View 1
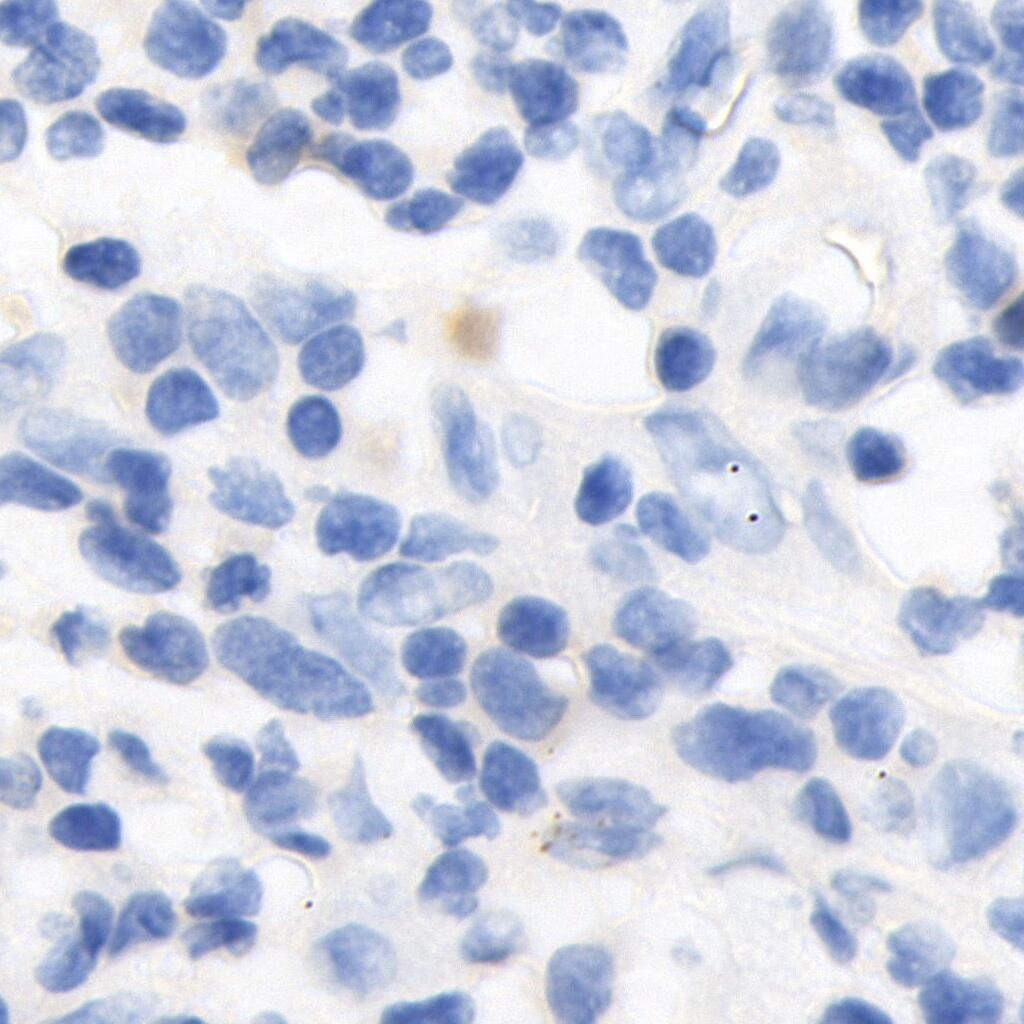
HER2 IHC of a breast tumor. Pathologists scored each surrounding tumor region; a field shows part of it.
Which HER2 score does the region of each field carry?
IHC score of the tumor region: 0 (negative).
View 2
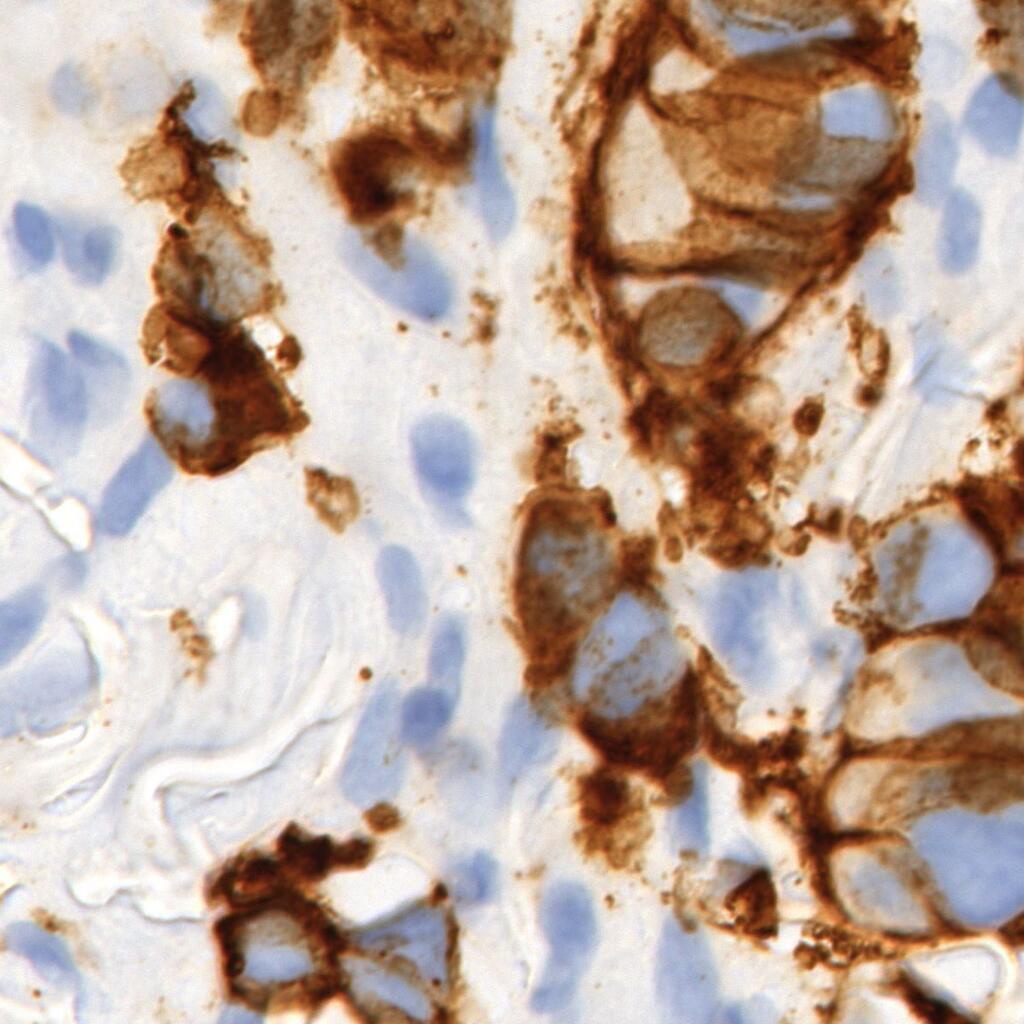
HER2 score of the region: 3+, positive. This score means strong, complete circumferential membrane staining in more than 10% of tumor cells.
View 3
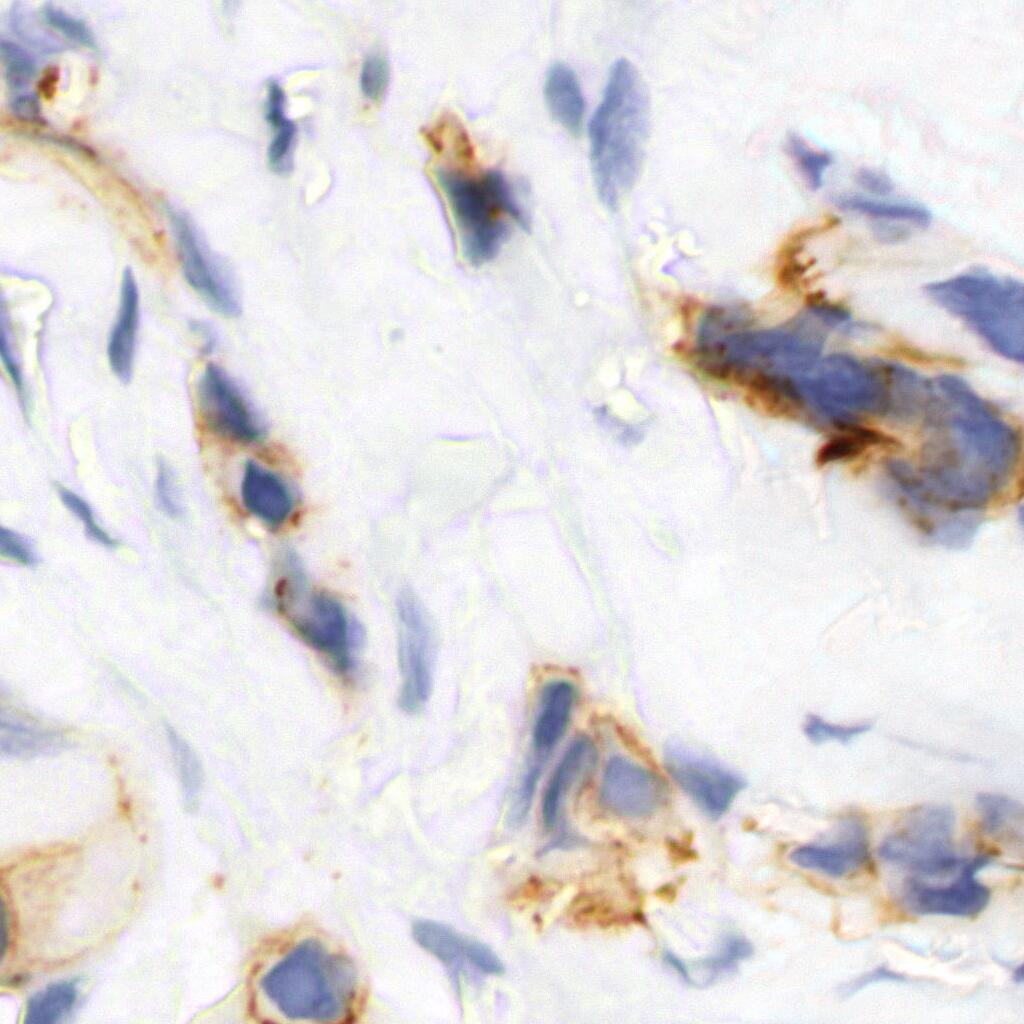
The region scores 1+, which is negative.
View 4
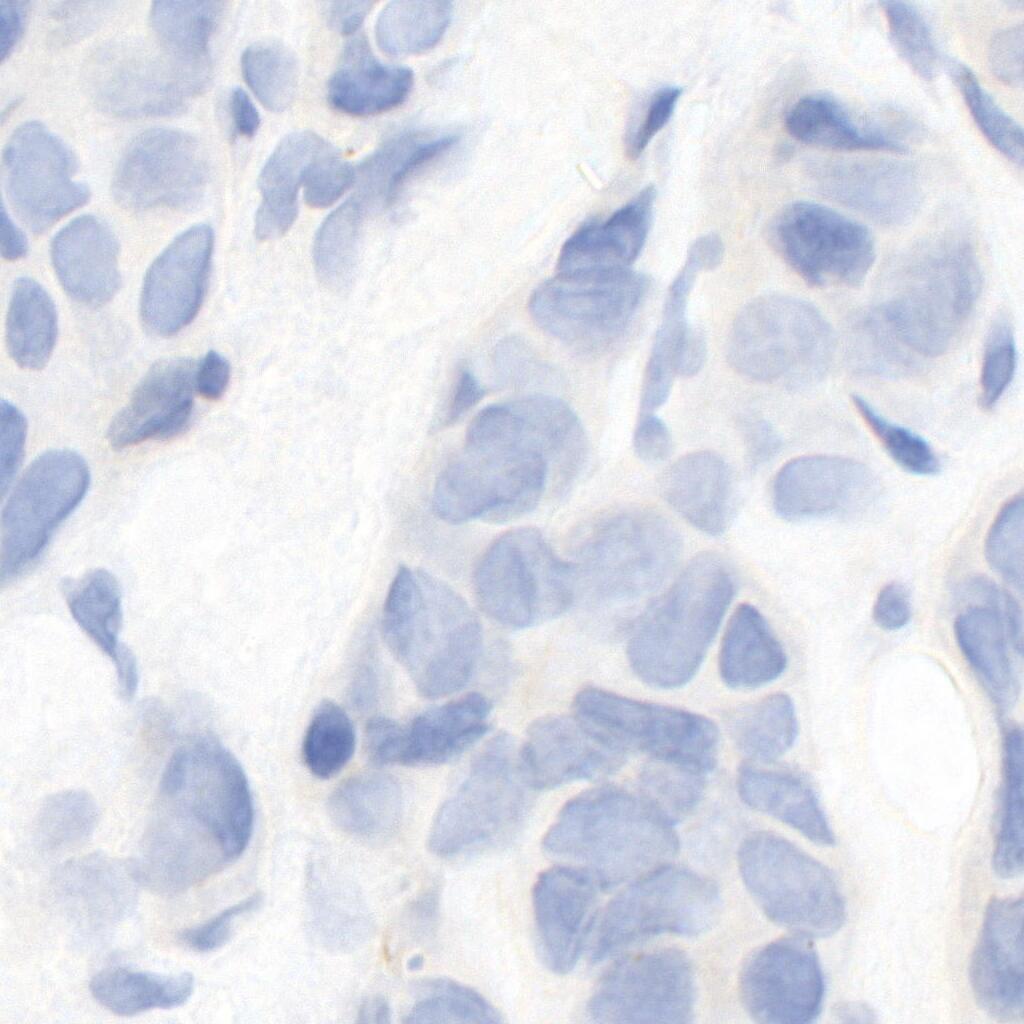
The region is negative for HER2 by immunohistochemistry (score 0).